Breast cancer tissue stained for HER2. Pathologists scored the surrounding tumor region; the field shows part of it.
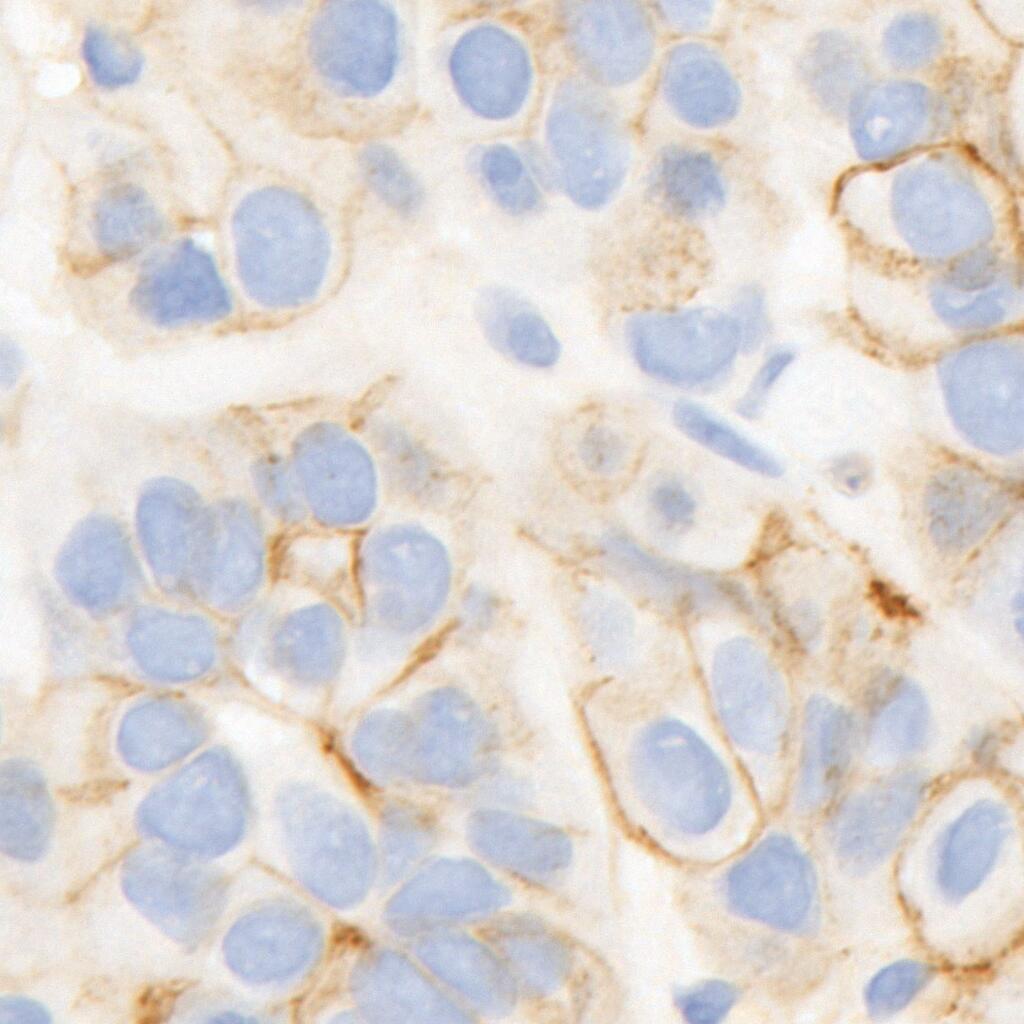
Region's HER2 IHC score: 1+
Interpretation: negative